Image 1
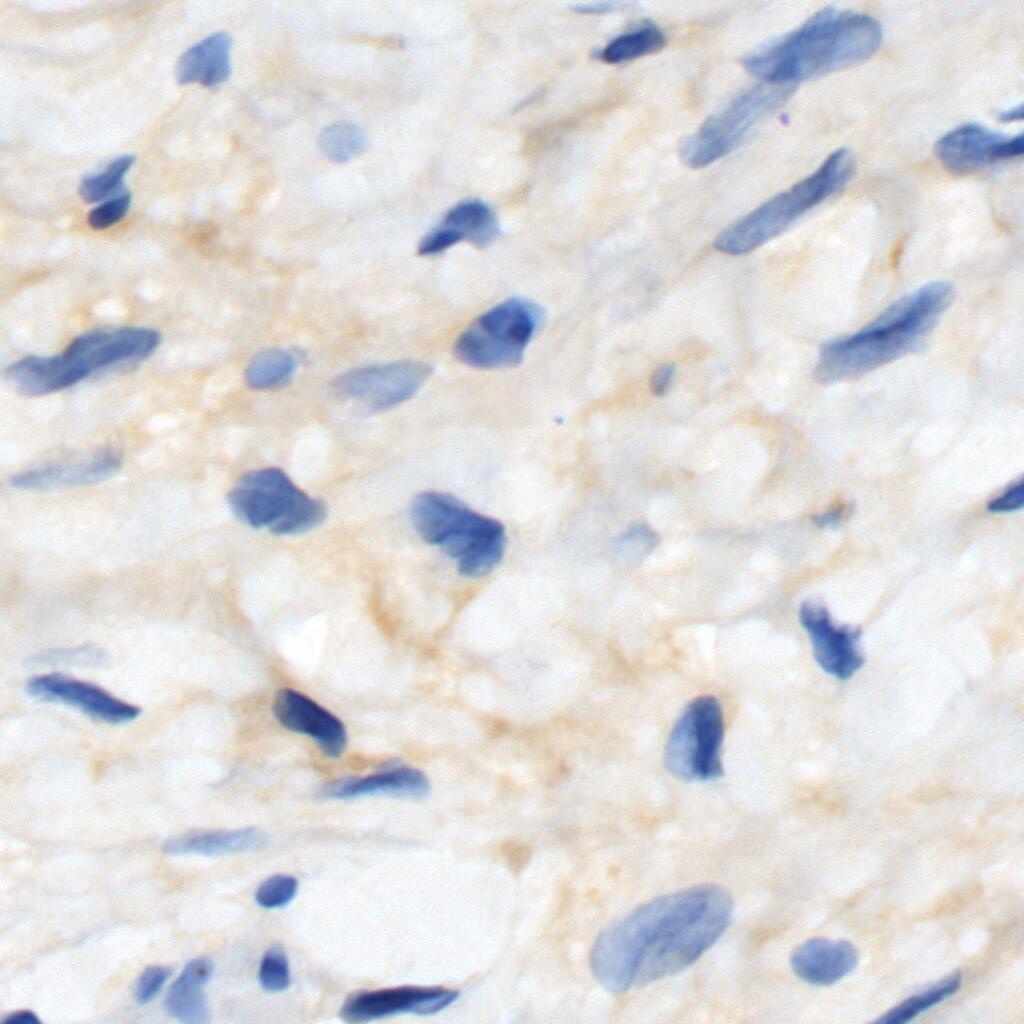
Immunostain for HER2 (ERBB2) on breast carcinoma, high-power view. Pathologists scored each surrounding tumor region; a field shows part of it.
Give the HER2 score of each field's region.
The region scores 0, which is negative.
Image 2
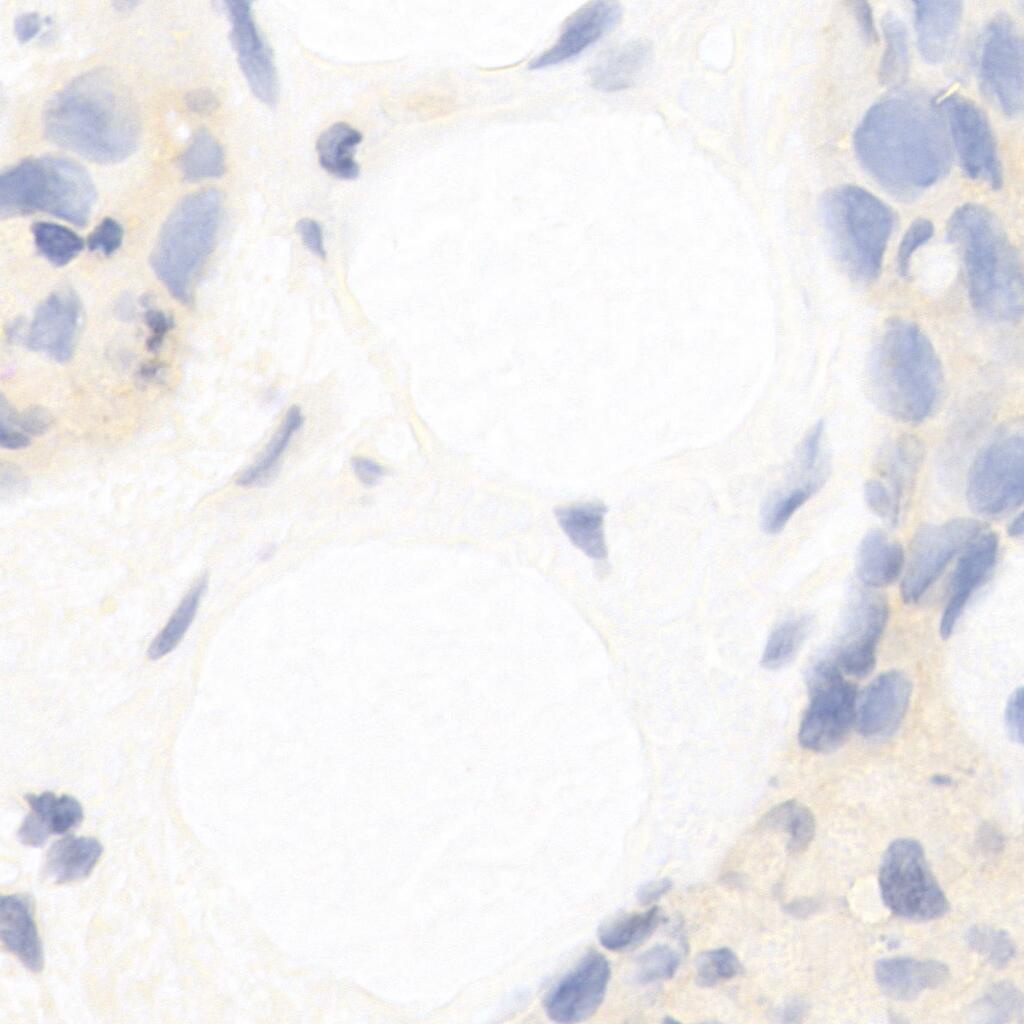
Region's HER2 IHC score: 0, negative.